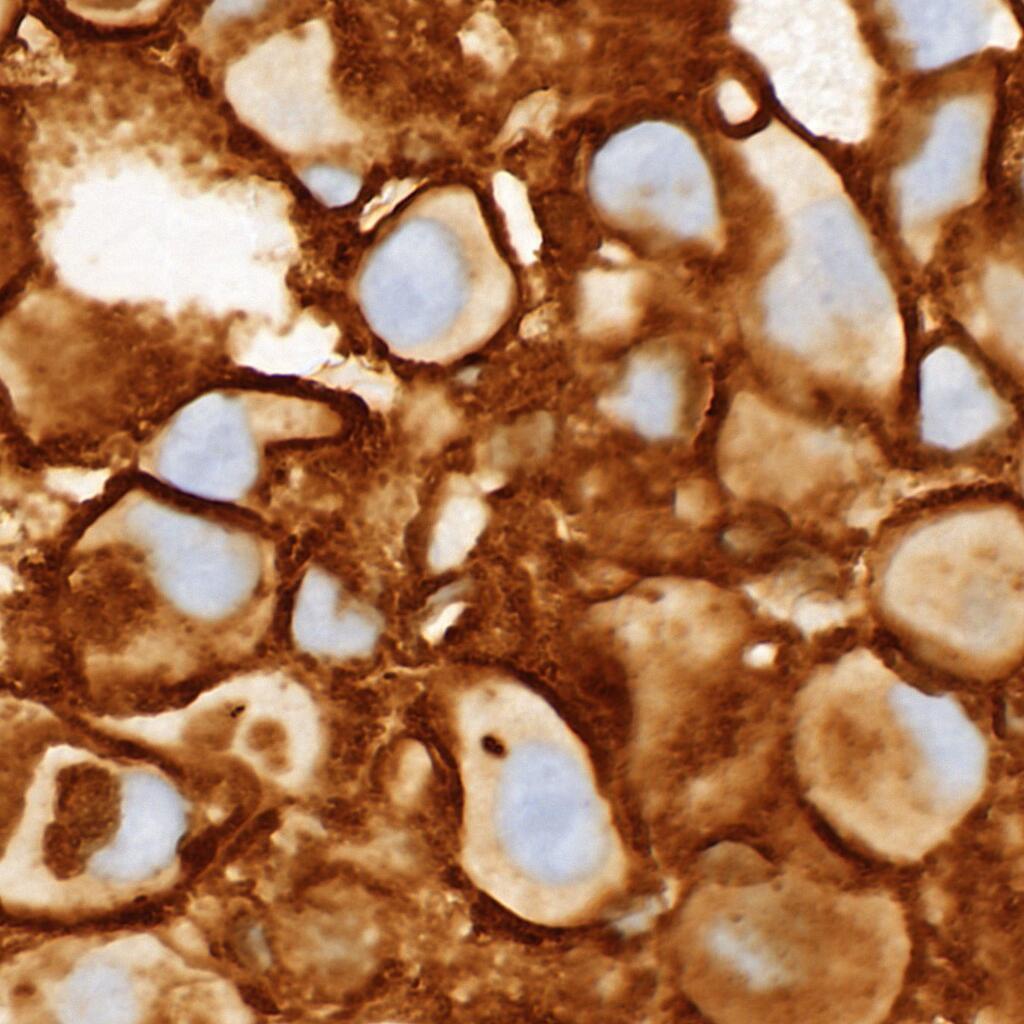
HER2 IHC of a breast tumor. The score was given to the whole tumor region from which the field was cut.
{"region_her2_score": "3+", "interpretation": "positive"}